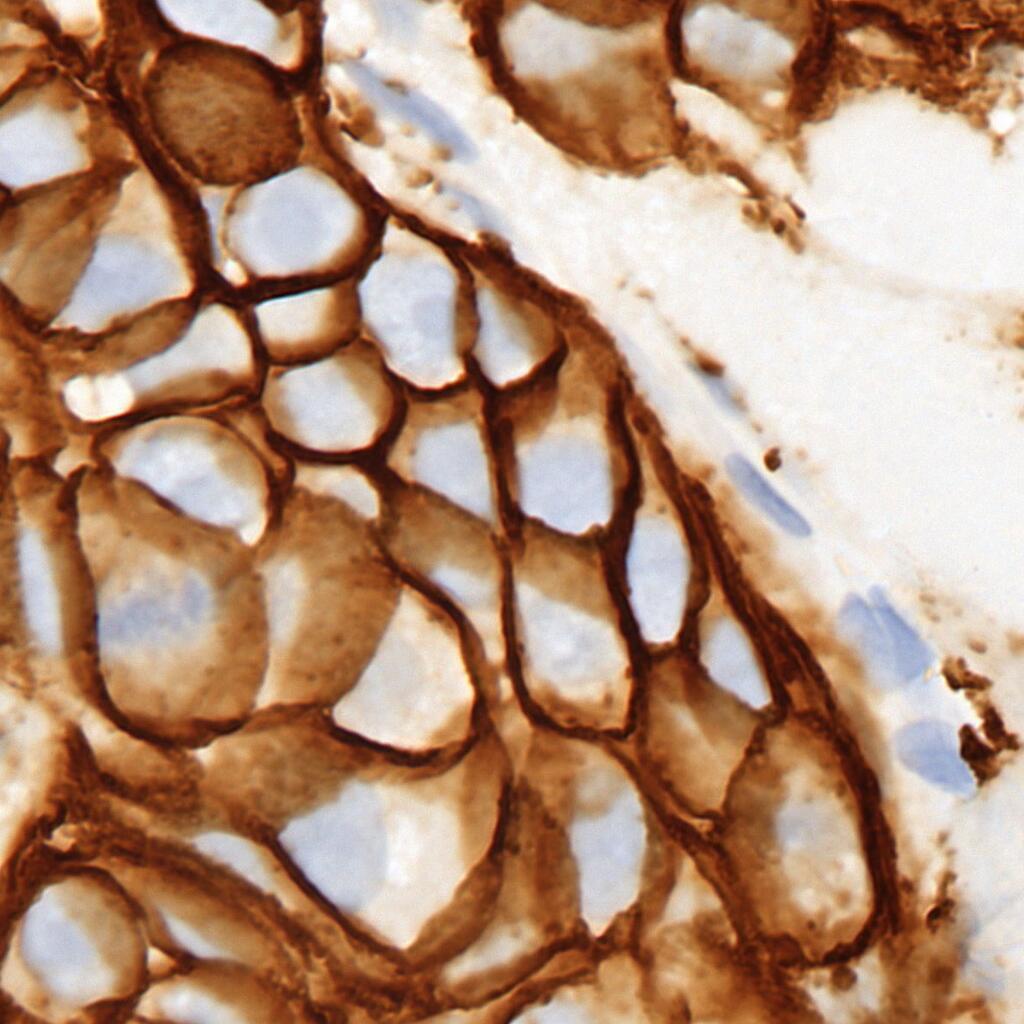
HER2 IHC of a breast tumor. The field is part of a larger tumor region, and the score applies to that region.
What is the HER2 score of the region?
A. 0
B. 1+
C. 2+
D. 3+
D. 3+